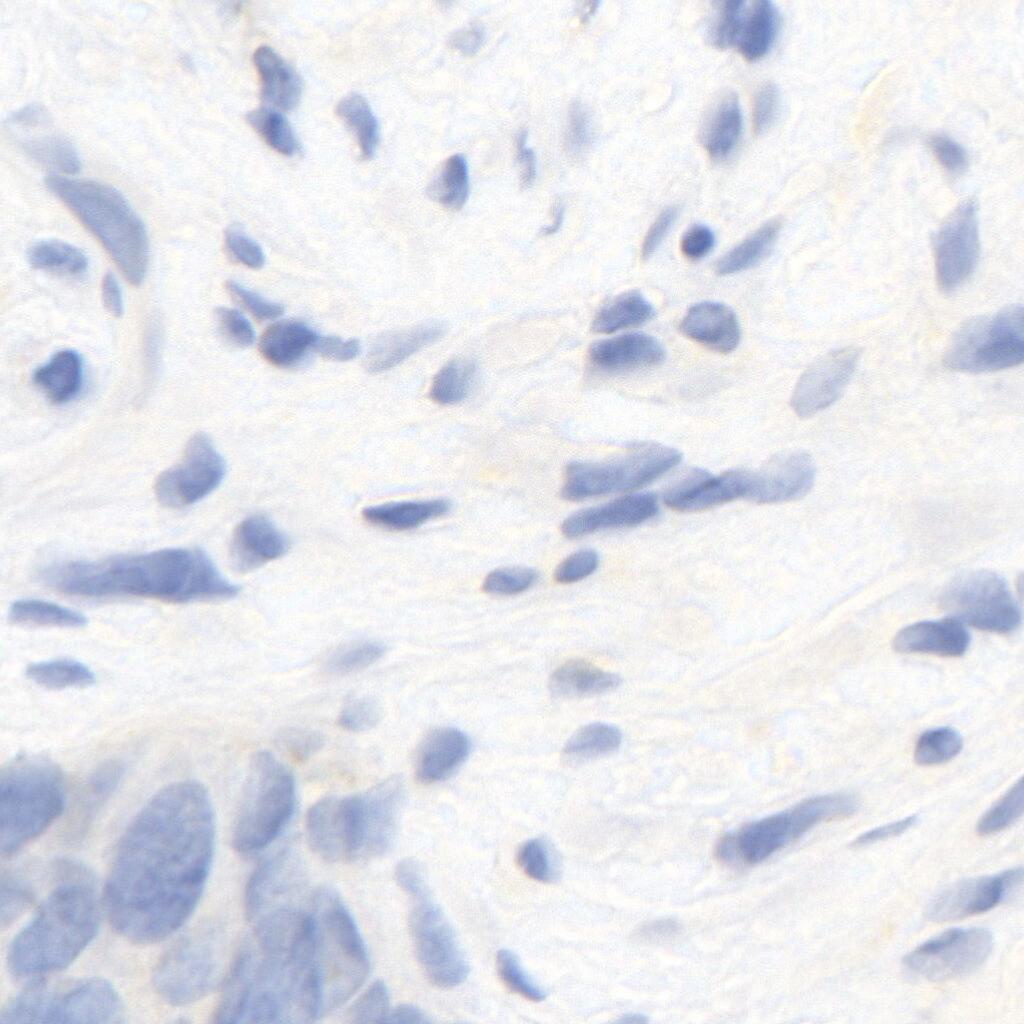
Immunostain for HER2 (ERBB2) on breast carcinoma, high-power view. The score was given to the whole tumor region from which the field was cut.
IHC score of the tumor region: 0 (negative).